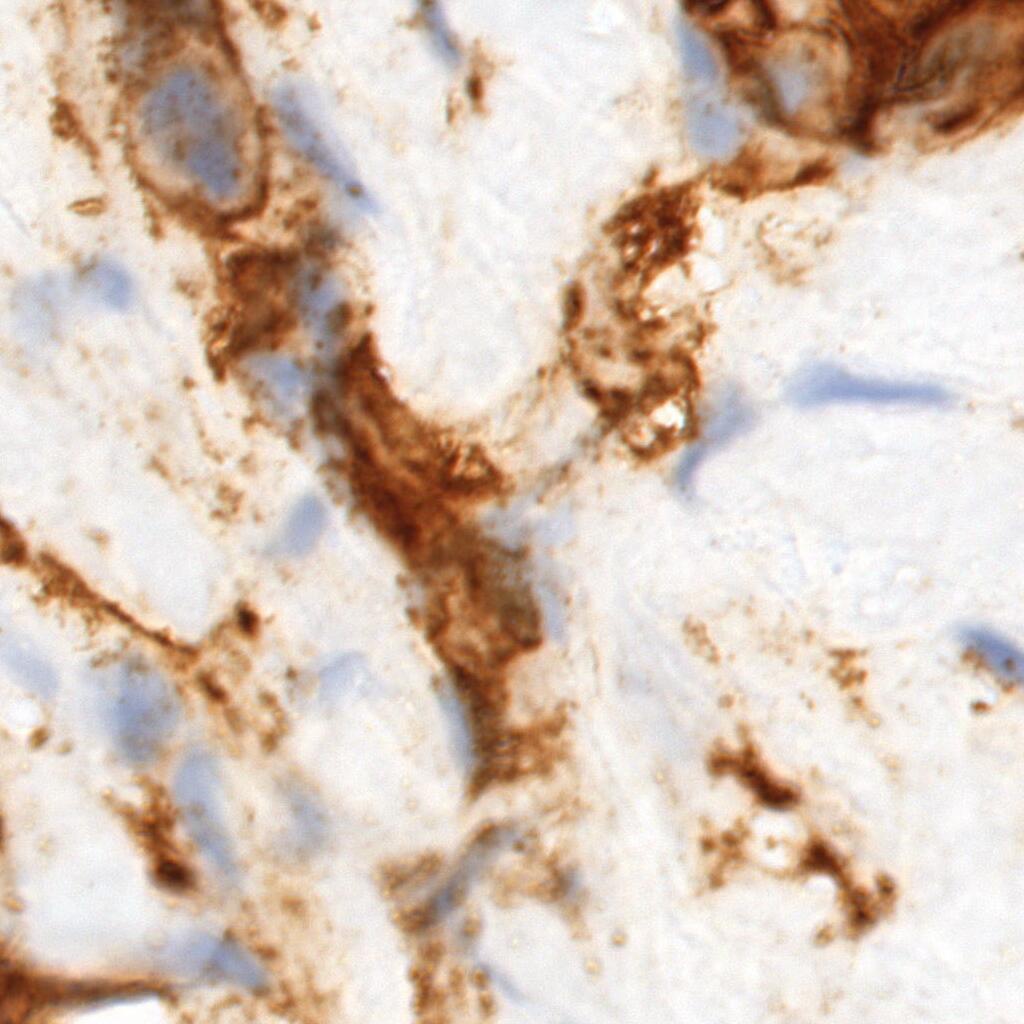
Immunostain for HER2 (ERBB2) on breast carcinoma, high-power view.
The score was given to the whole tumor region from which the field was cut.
The region scores 3+, a score defined as strong, complete circumferential membrane staining in more than 10% of tumor cells. The result is positive.